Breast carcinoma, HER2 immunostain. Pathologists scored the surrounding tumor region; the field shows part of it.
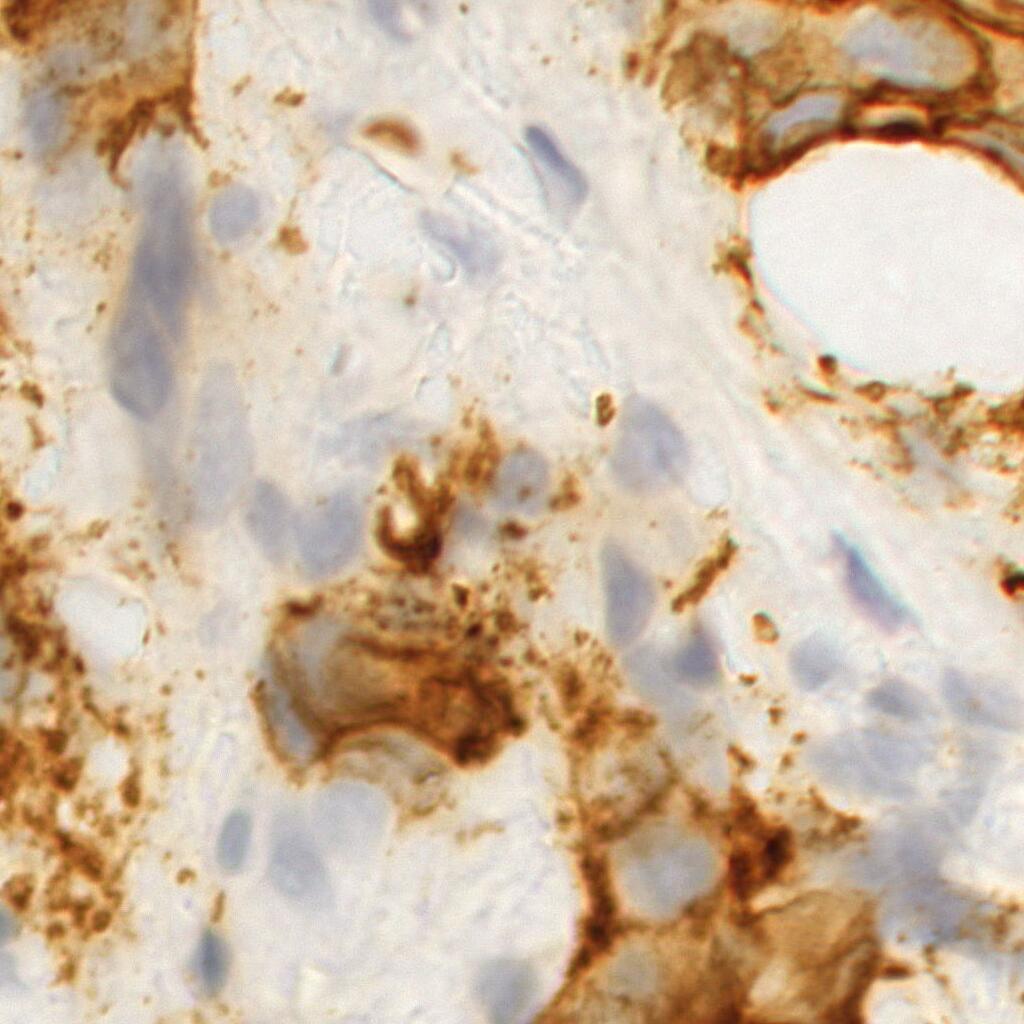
{"region_her2_ihc_score": "3+", "interpretation": "positive"}